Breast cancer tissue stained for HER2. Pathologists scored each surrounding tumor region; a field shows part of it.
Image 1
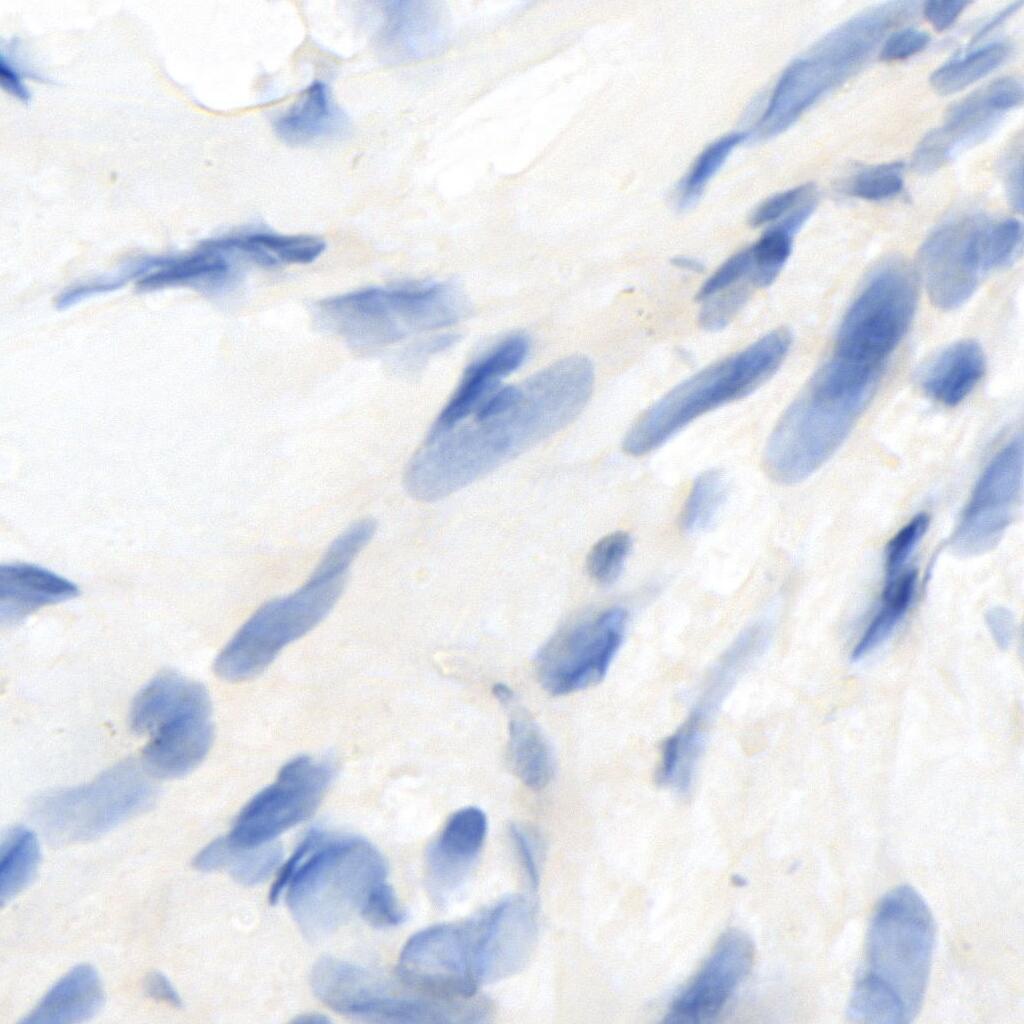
IHC score of the tumor region: 0, negative.
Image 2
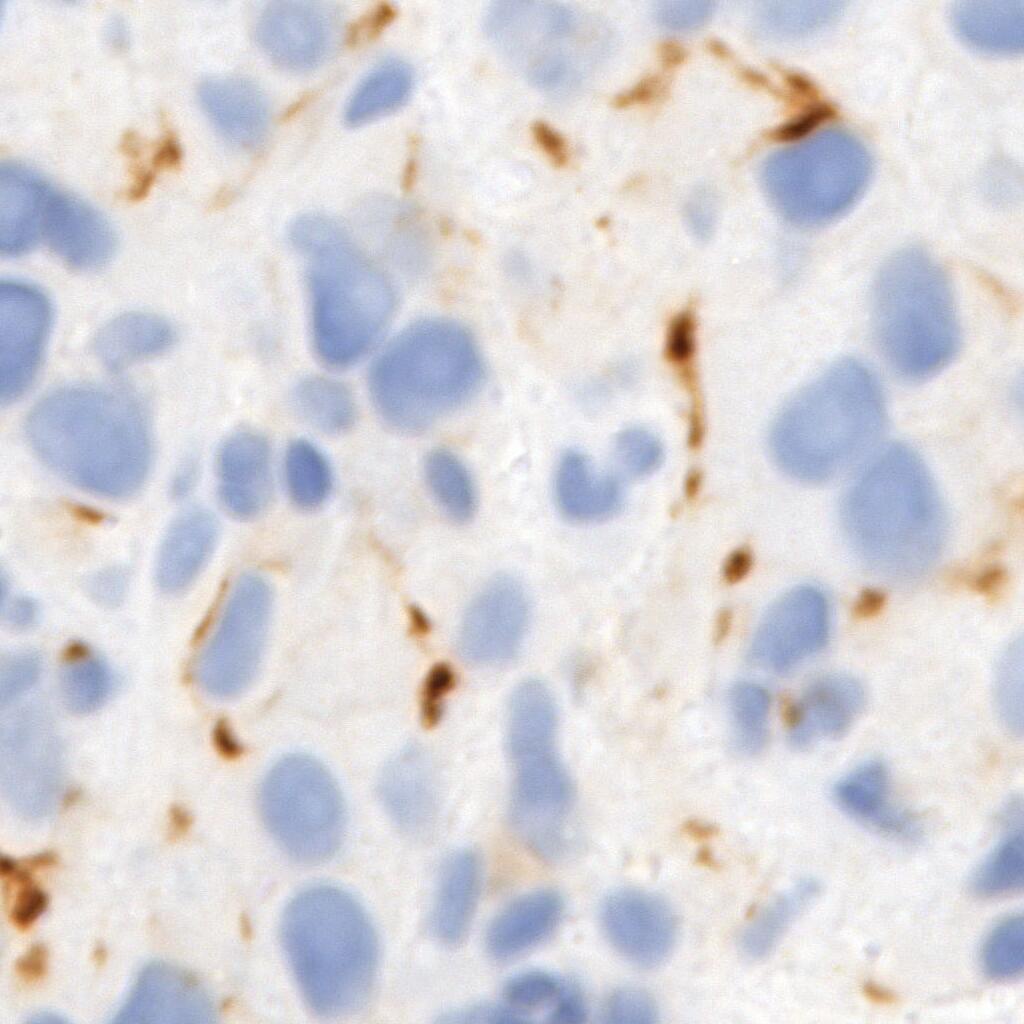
The region scores 1+, a score defined as faint or weak, incomplete membrane staining. The result is negative.